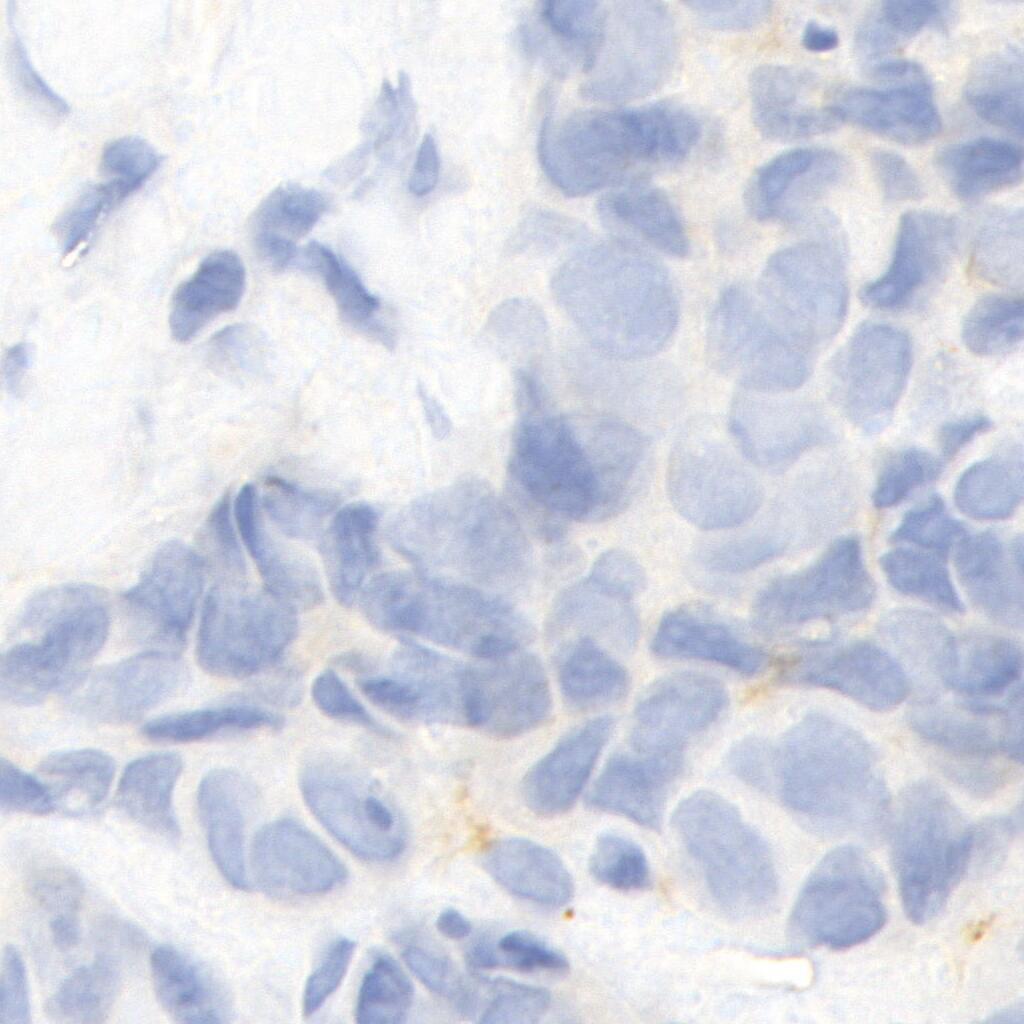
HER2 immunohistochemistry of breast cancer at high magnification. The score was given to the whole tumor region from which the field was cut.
IHC score of the tumor region: 0 (negative).